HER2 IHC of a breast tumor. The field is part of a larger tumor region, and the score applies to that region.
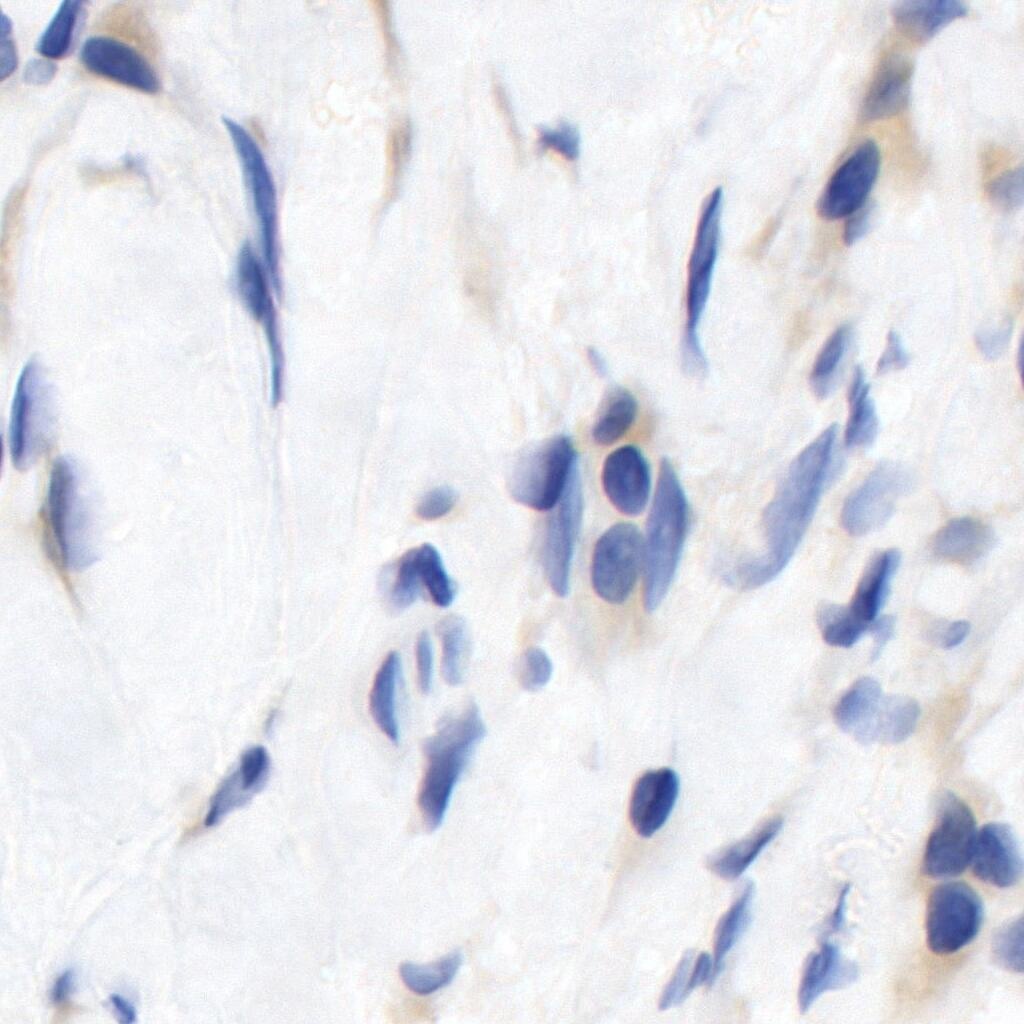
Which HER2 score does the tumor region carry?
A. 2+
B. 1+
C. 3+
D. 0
D. 0